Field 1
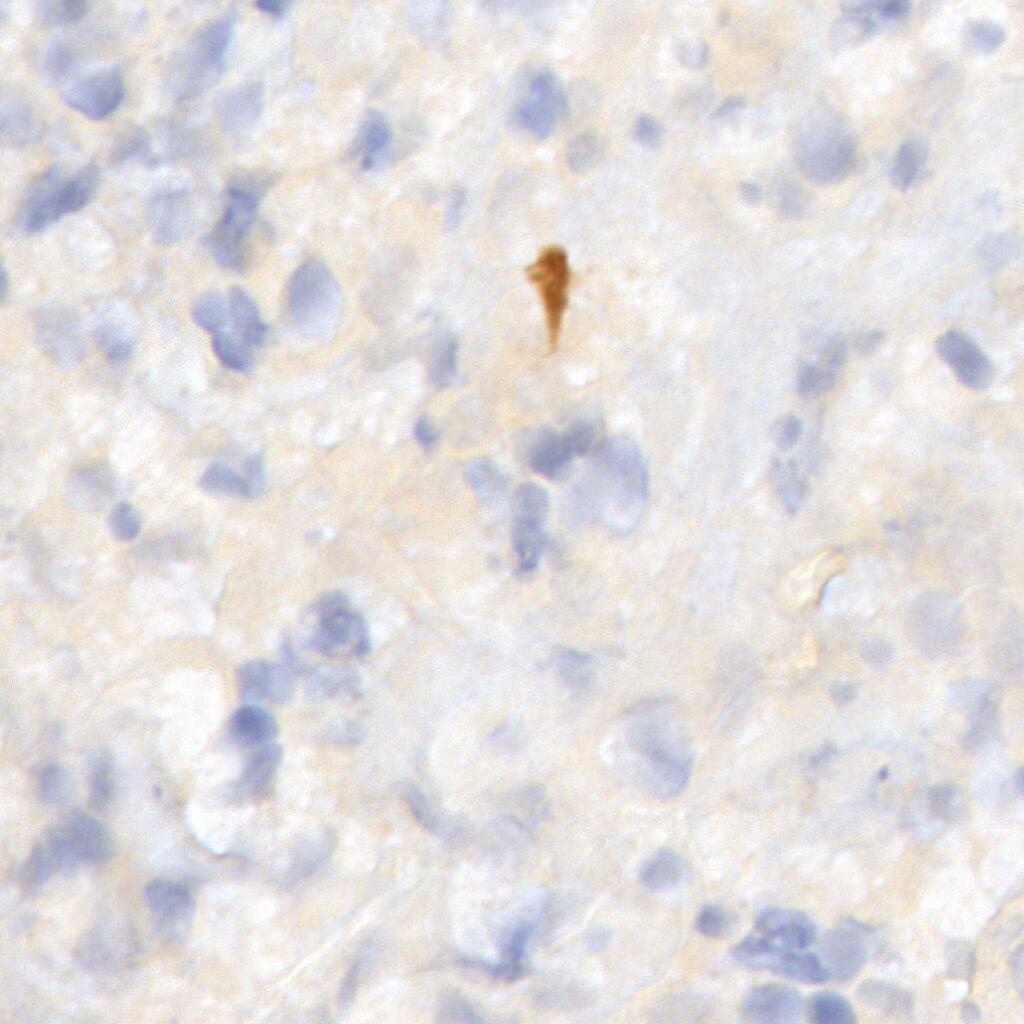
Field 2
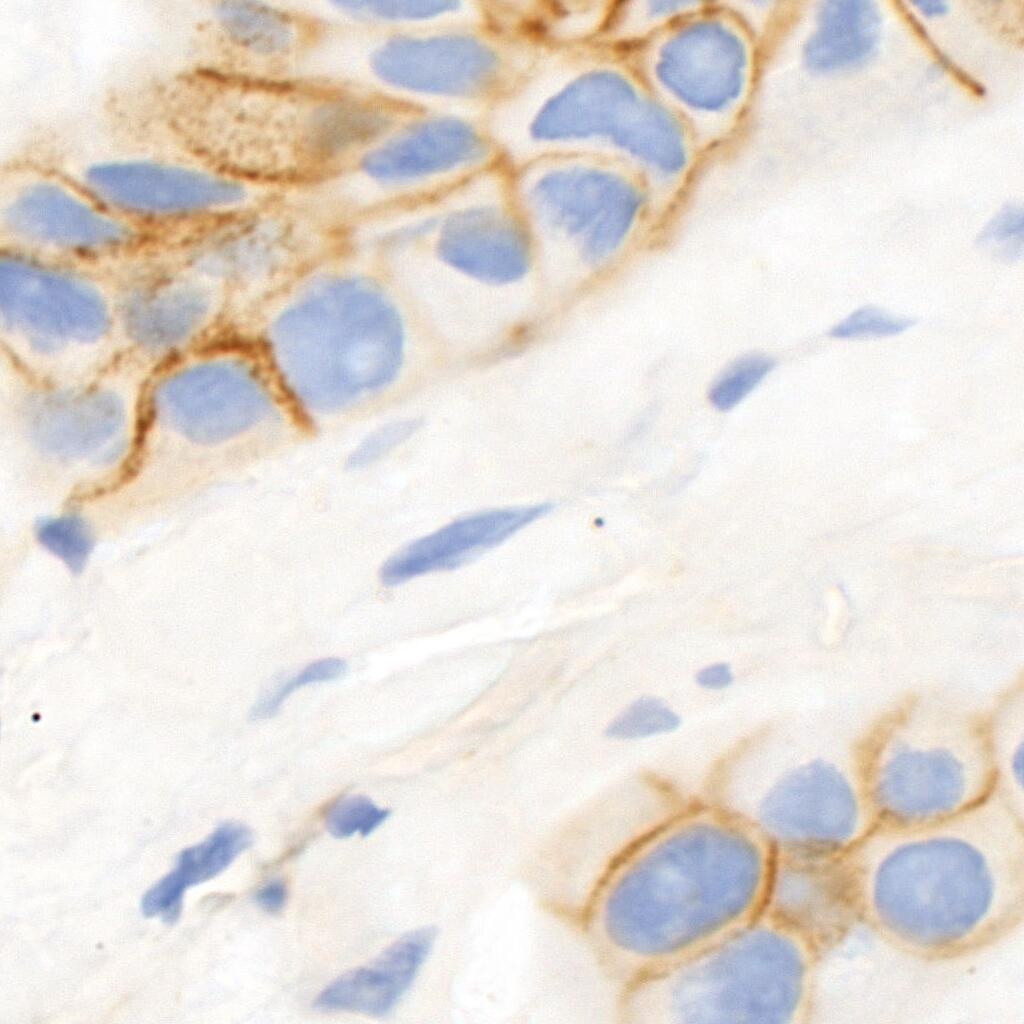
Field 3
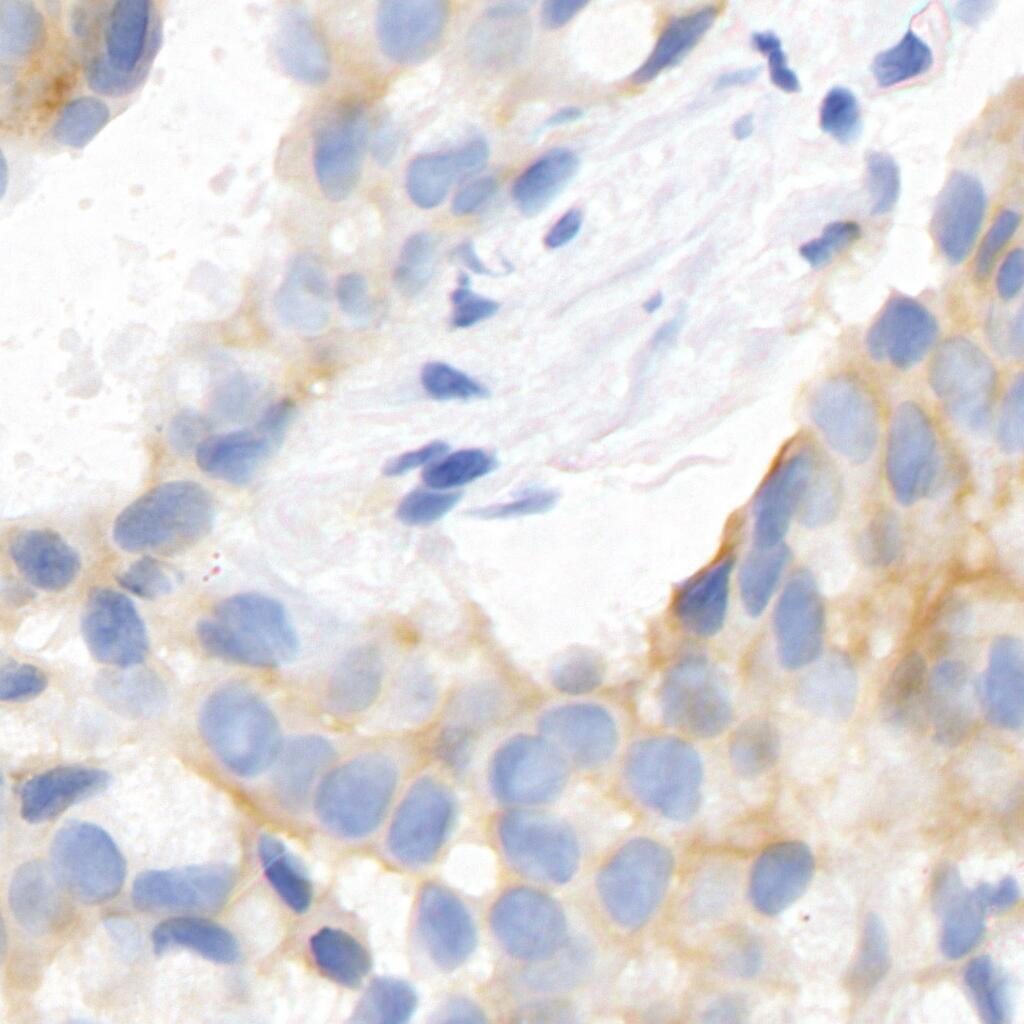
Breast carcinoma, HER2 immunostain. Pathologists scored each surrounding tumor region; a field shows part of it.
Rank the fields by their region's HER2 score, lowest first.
Field 1 (0), Field 3 (1+), Field 2 (2+).
Field 1: negative.
Field 2: equivocal.
Field 3: negative.